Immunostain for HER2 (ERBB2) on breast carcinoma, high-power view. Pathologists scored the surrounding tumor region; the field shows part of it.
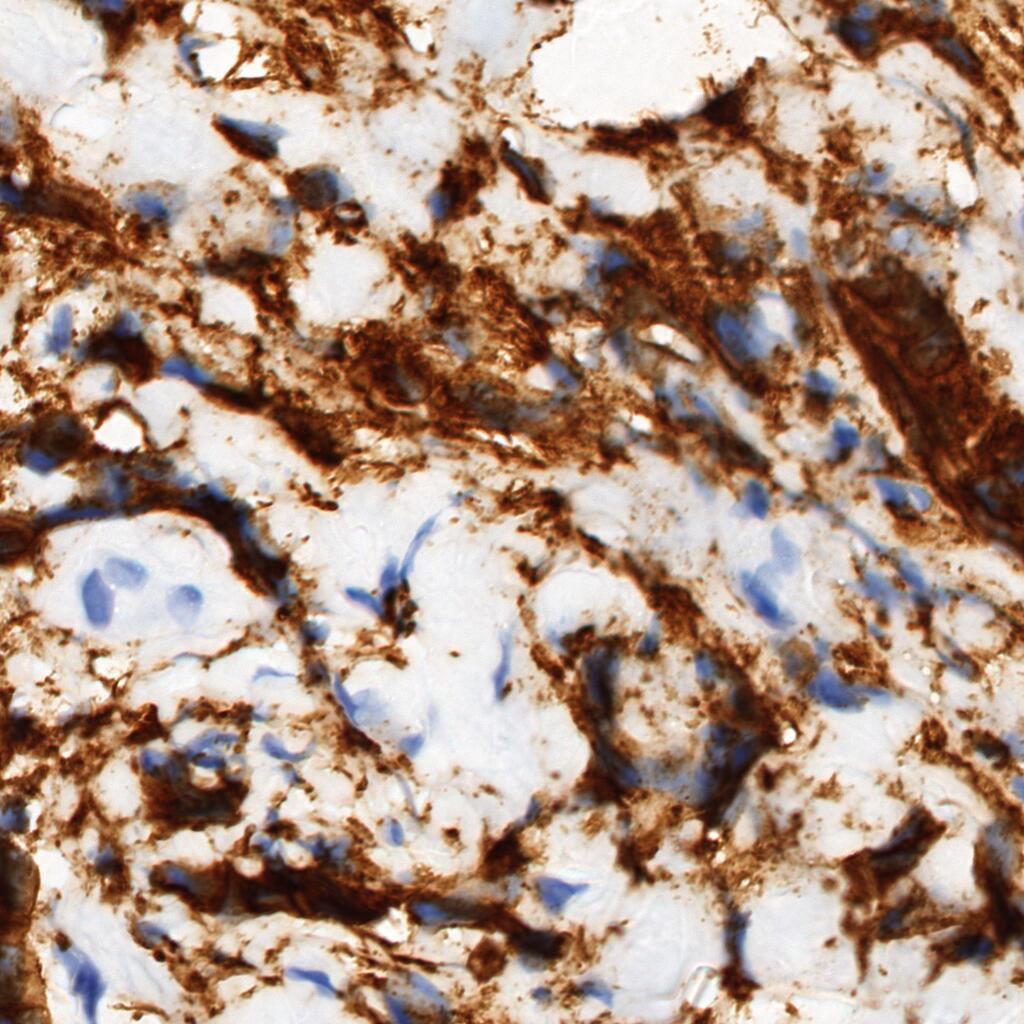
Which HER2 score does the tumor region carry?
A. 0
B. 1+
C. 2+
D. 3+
D. 3+